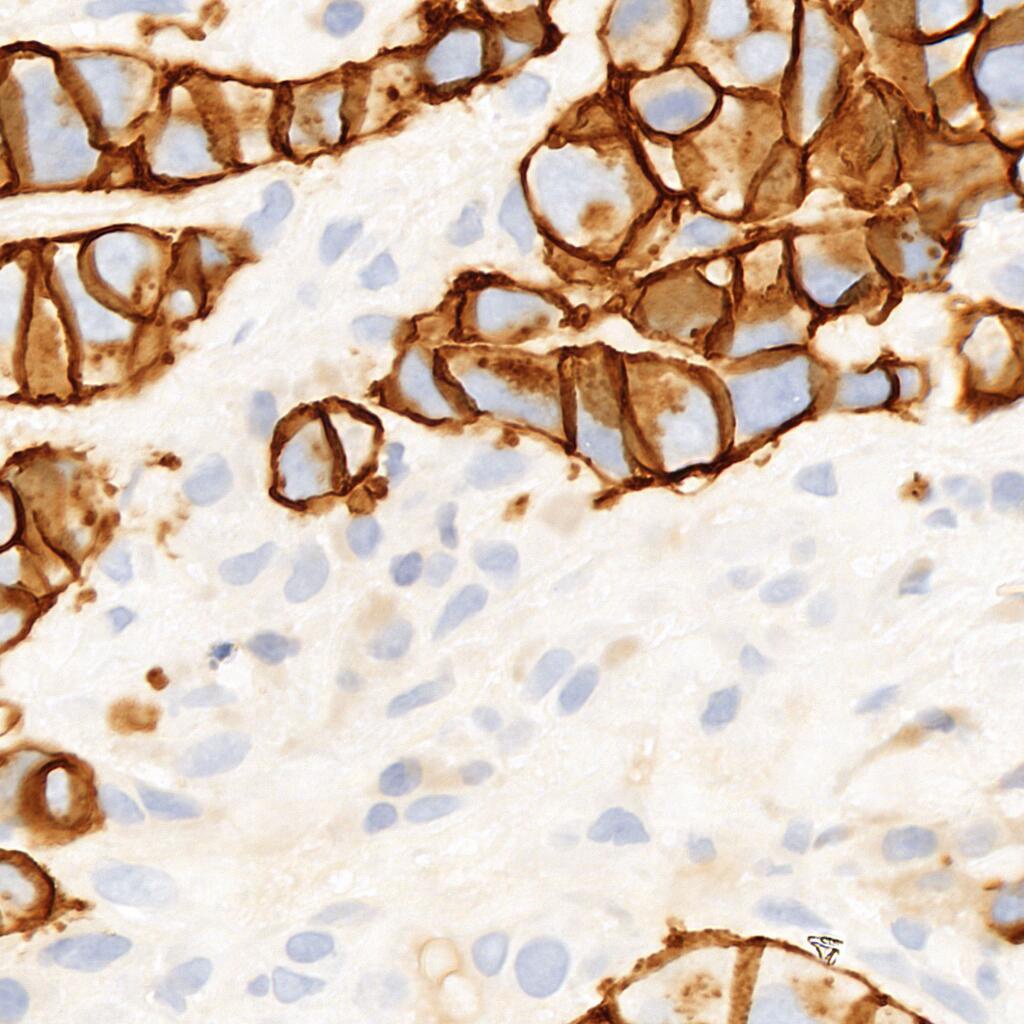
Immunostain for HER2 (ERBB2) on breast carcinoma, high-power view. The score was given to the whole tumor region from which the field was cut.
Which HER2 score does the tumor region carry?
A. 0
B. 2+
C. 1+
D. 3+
D. 3+